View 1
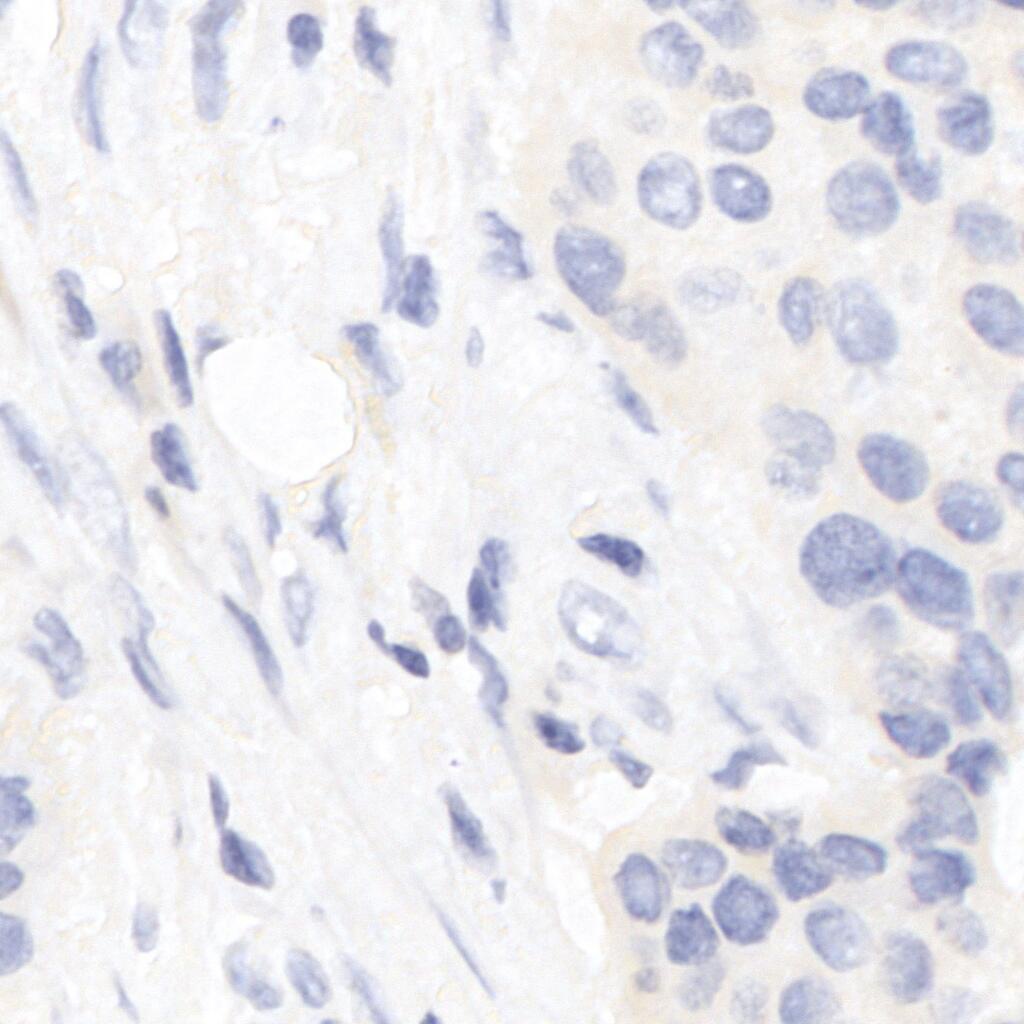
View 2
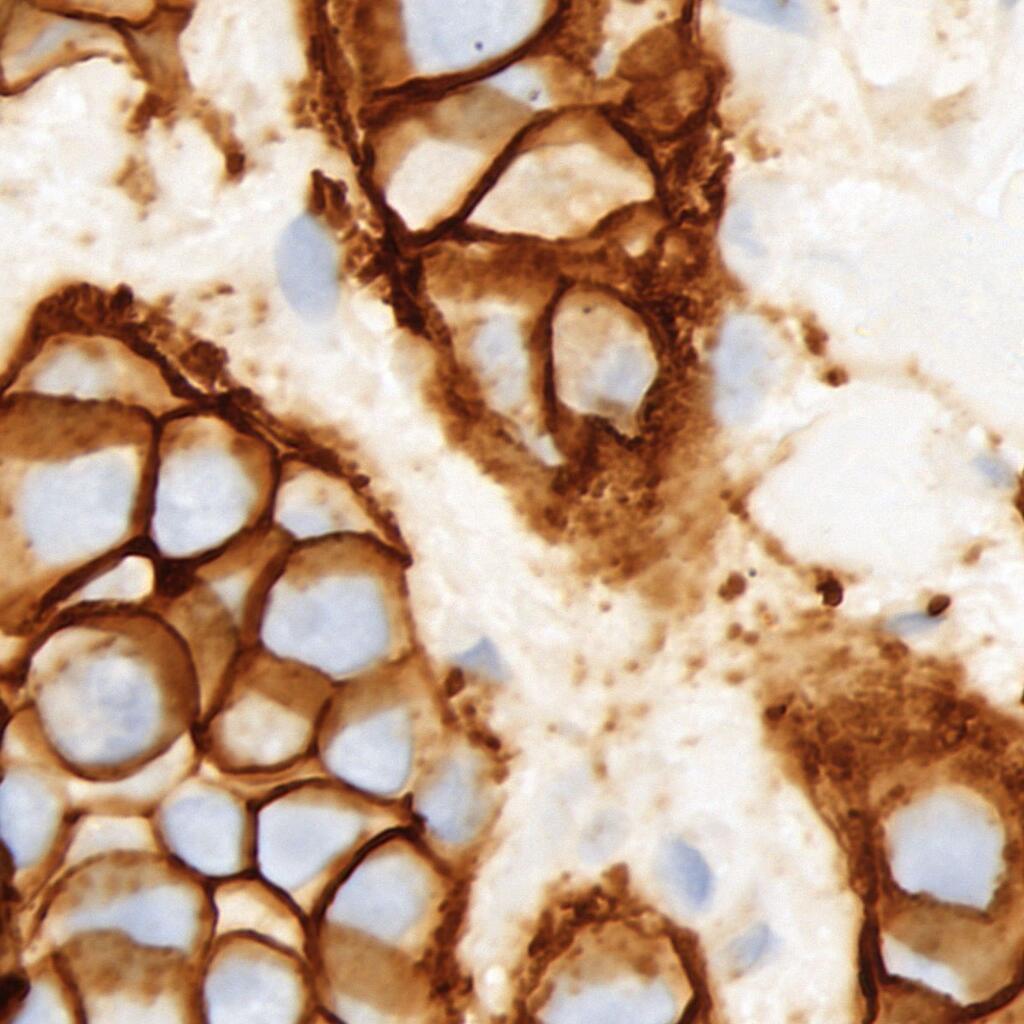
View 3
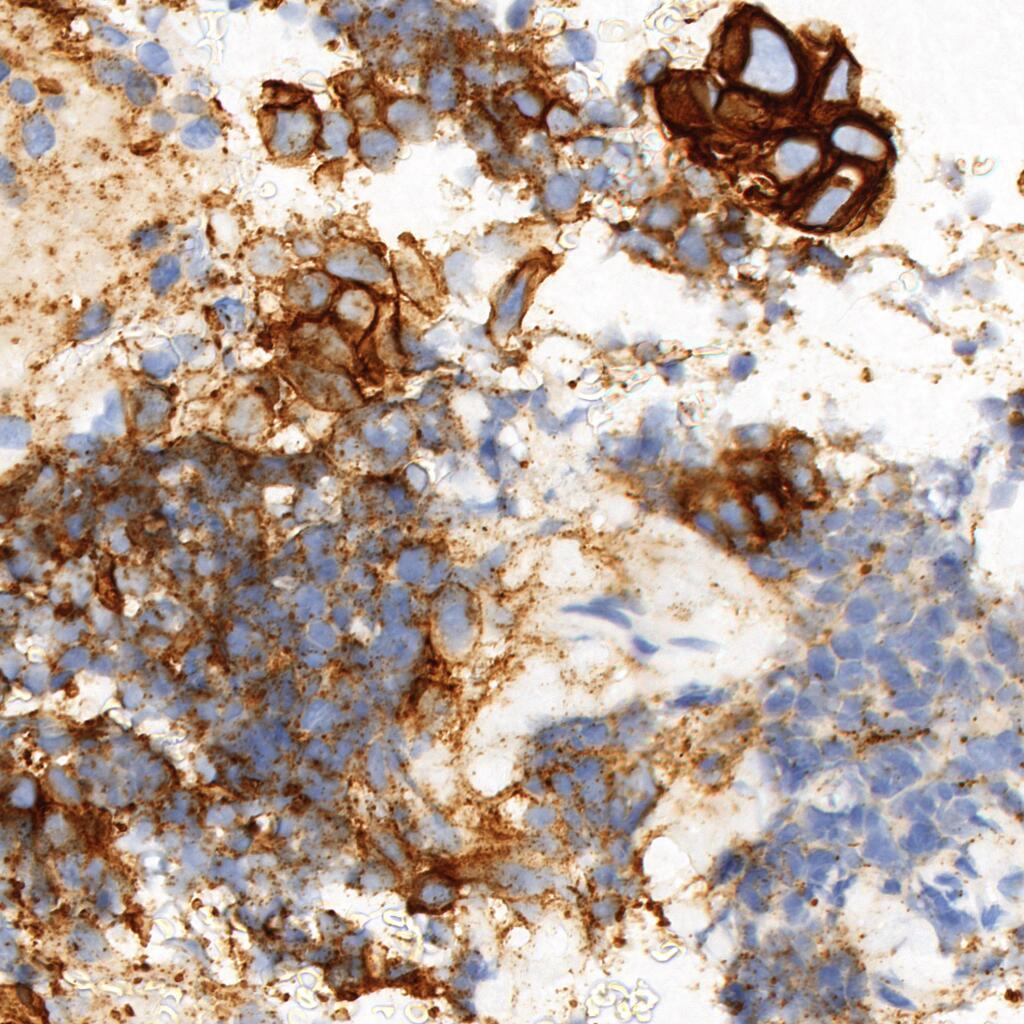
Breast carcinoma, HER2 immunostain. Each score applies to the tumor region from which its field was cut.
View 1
The region is negative for HER2 by immunohistochemistry (score 0).
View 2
The region is positive for HER2 by immunohistochemistry (score 3+).
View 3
HER2 score of the region: 3+, positive.